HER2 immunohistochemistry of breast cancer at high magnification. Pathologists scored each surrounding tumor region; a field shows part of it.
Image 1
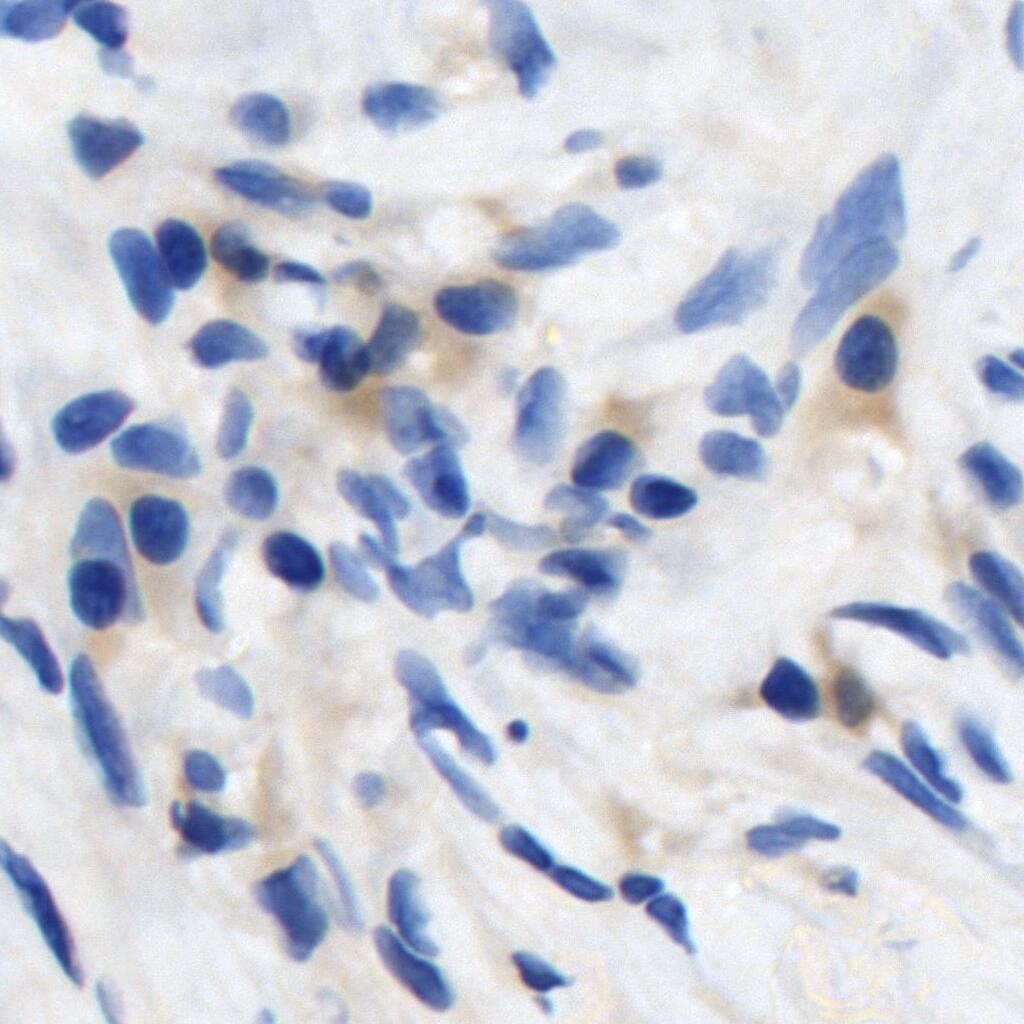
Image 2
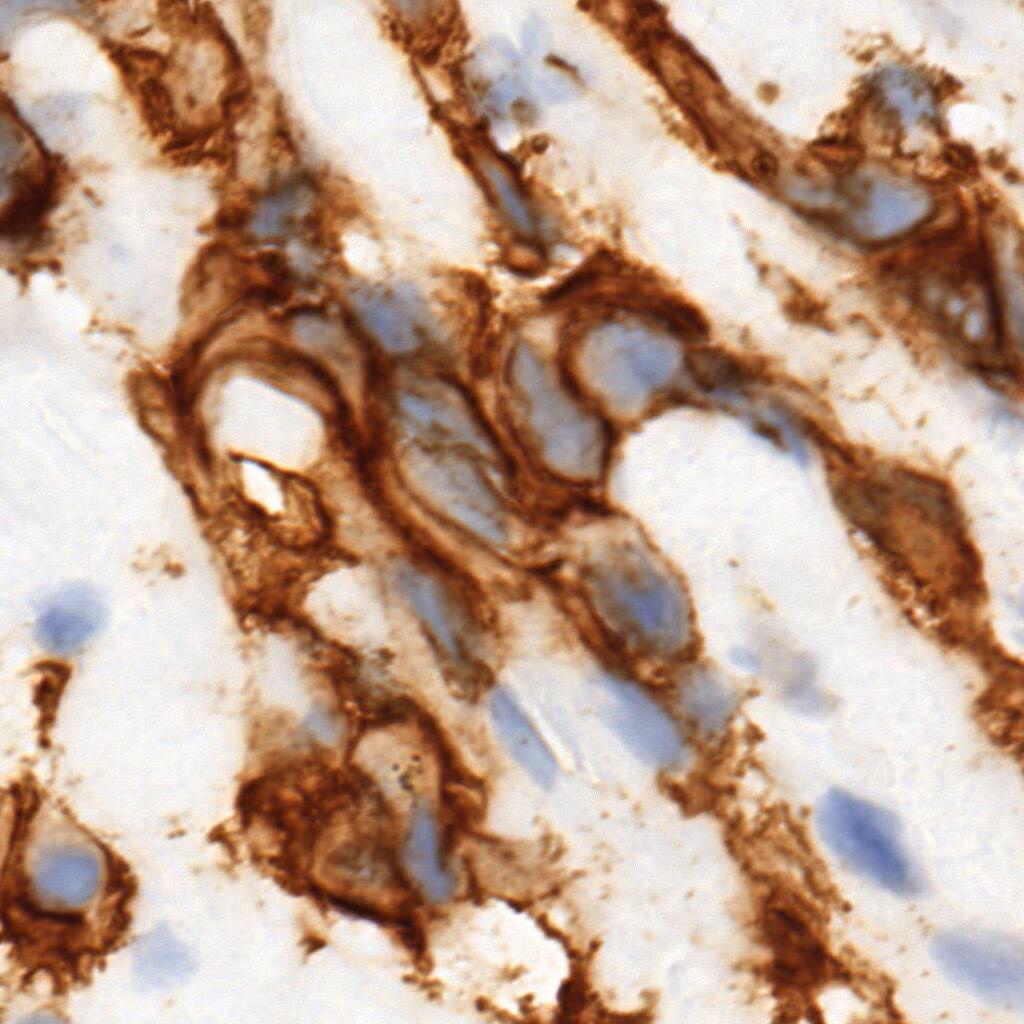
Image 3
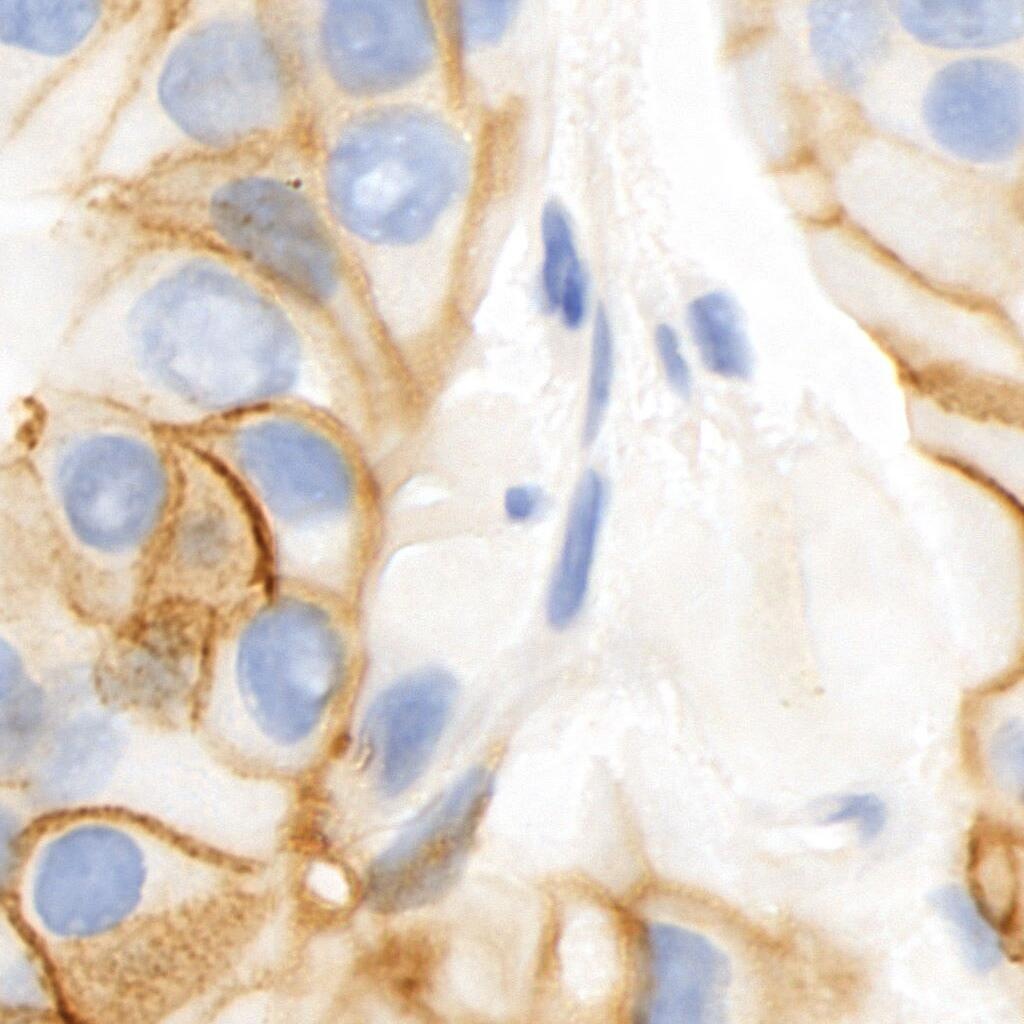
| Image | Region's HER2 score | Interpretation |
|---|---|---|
| 1 | 0 | negative |
| 2 | 3+ | positive |
| 3 | 2+ | equivocal |